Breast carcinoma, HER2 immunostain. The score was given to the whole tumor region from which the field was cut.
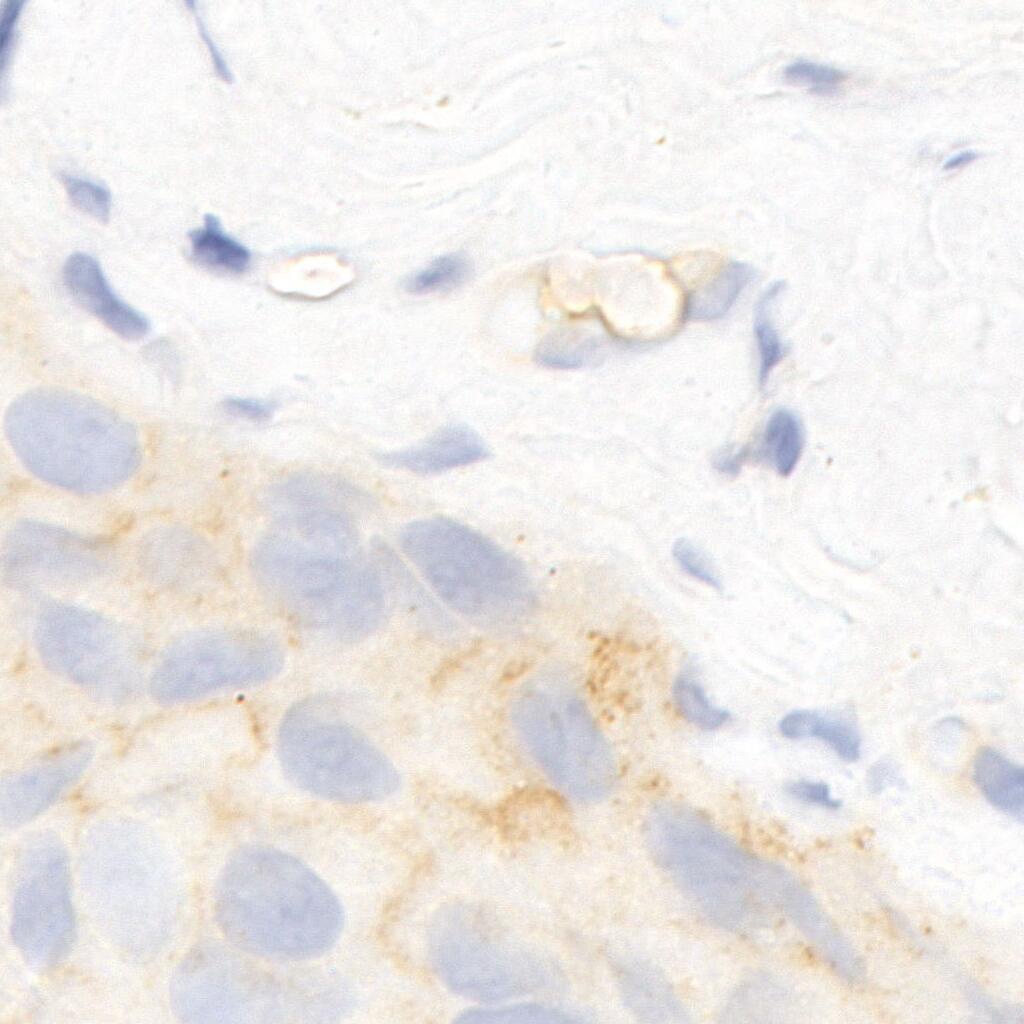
The region is negative for HER2 by immunohistochemistry (score 1+).